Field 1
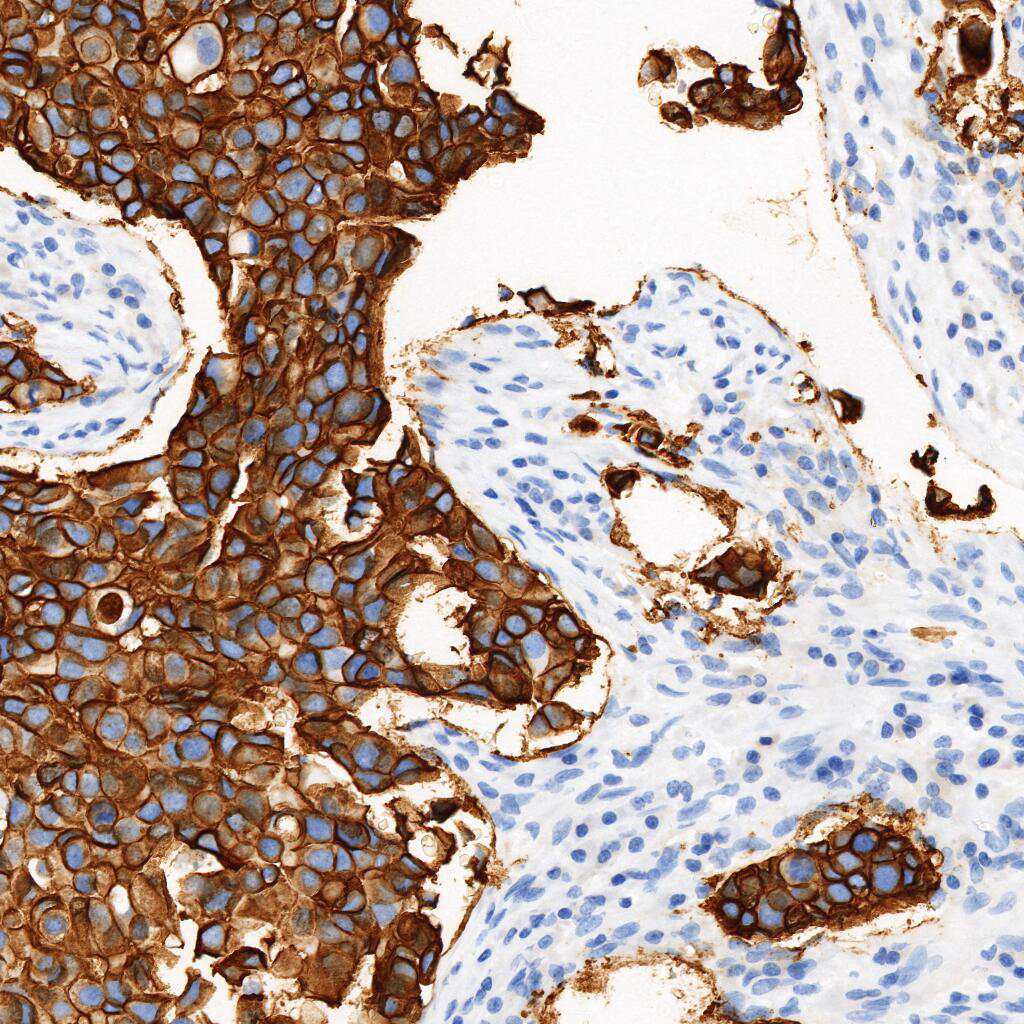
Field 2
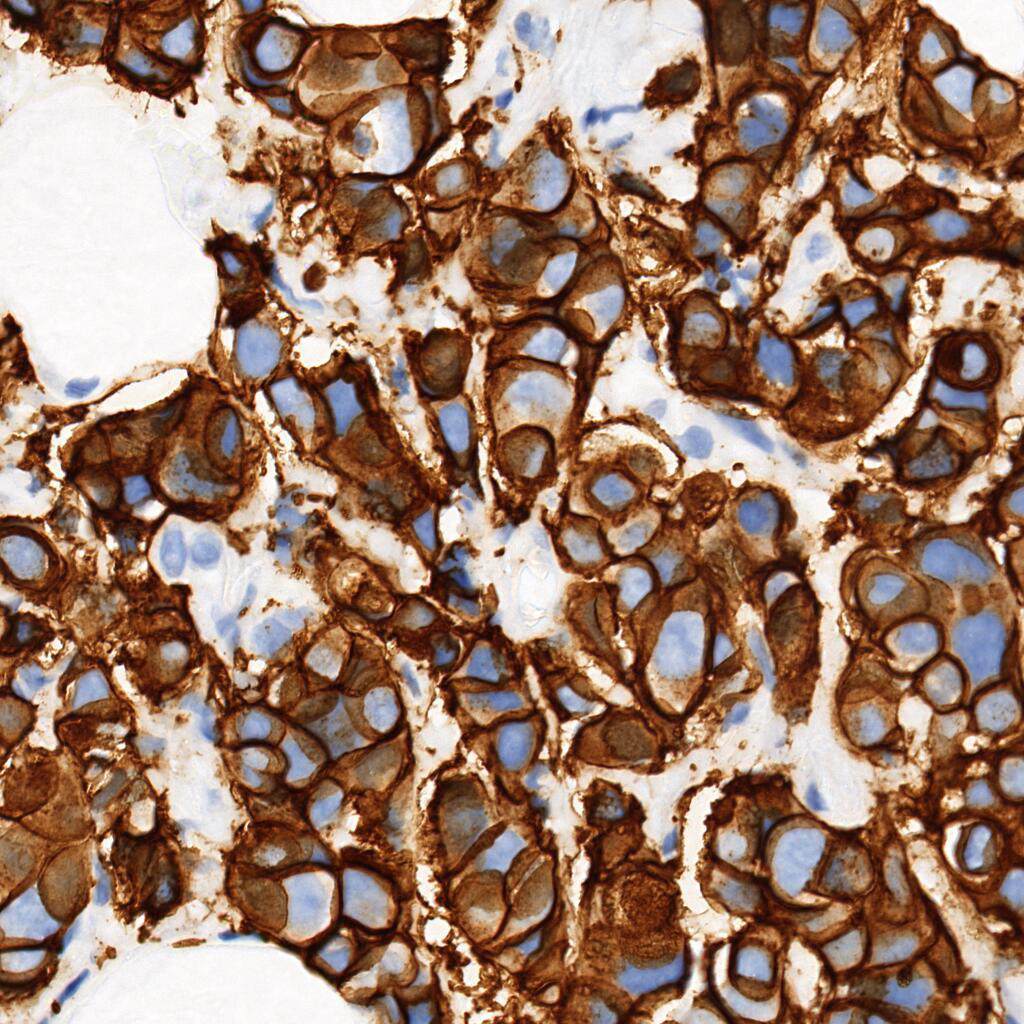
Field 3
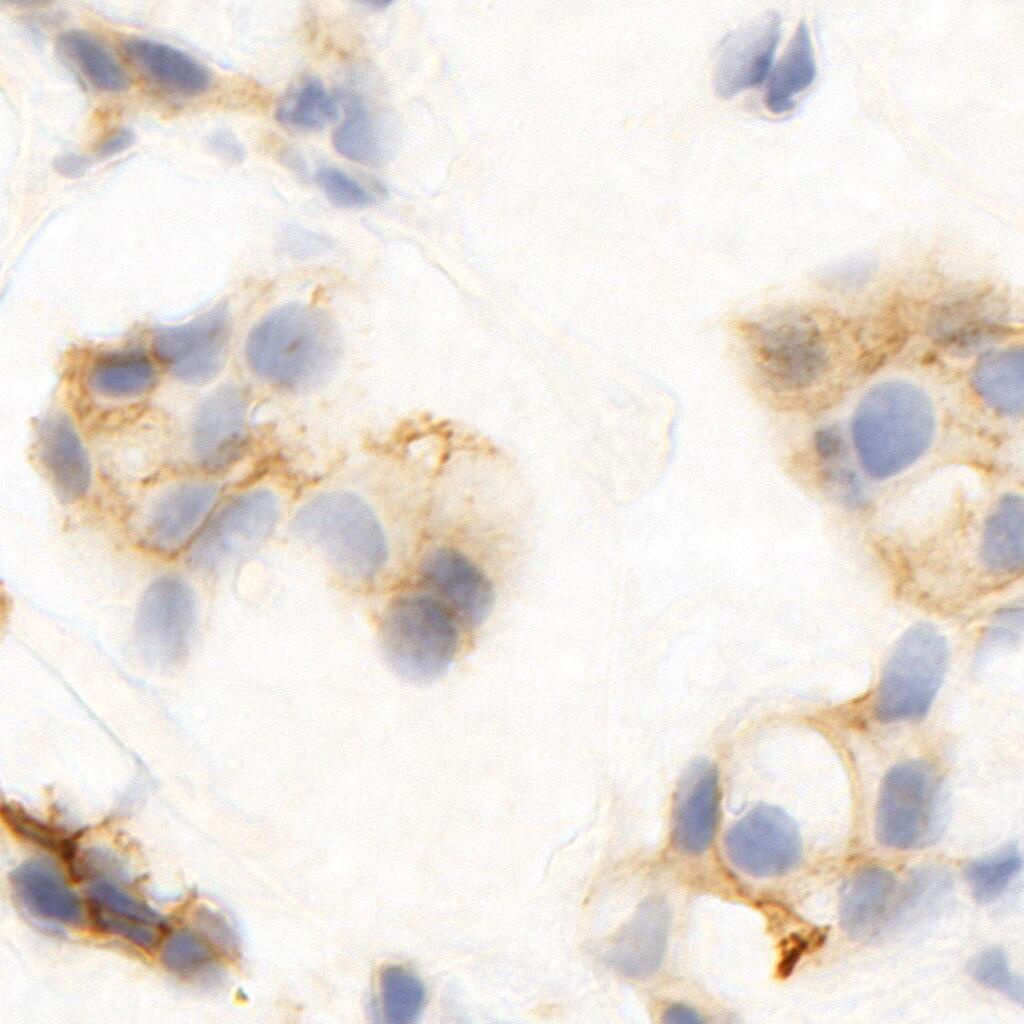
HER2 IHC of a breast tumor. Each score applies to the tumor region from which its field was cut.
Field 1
Region's HER2 IHC score: 3+ (positive).
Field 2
The region scores 3+, which is positive.
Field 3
The region scores 1+, which is negative.